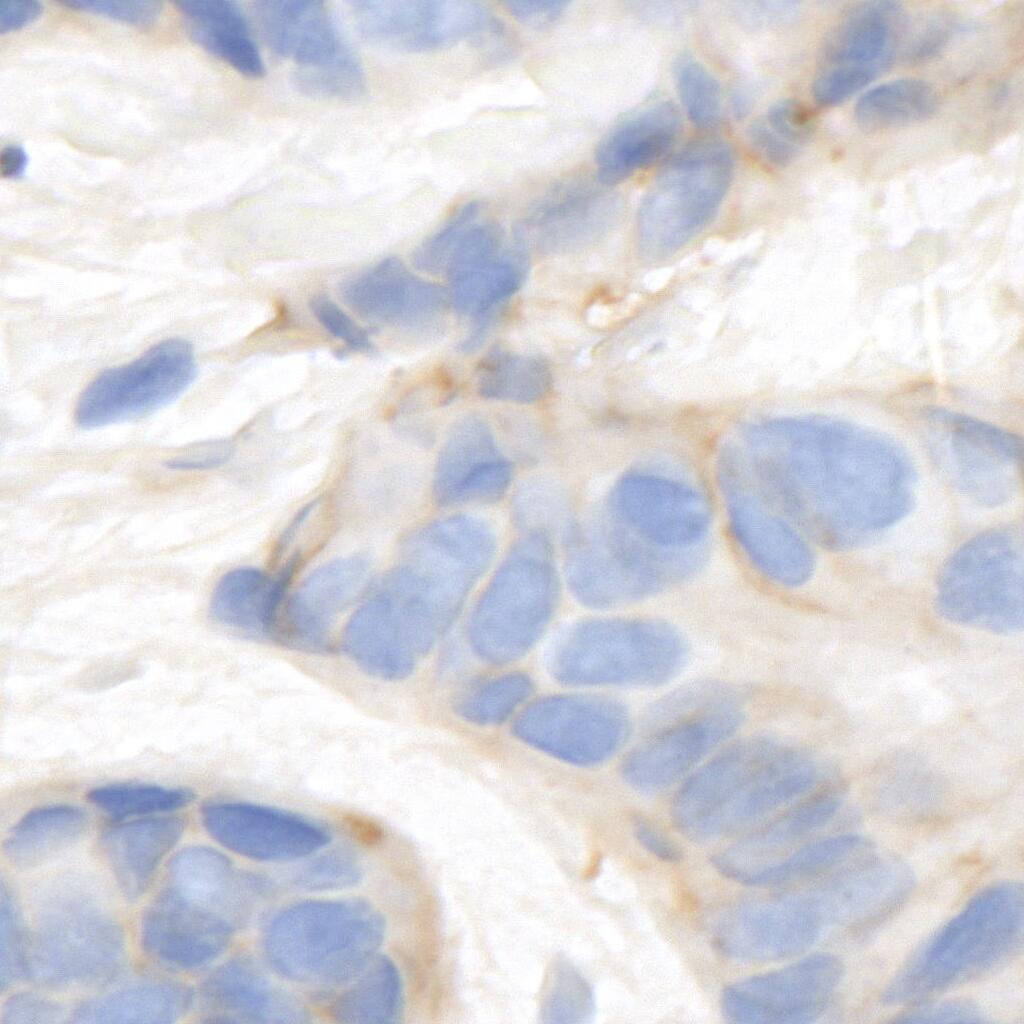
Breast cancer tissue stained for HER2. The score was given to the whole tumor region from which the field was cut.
HER2 score of the region: 1+
Interpretation: negative